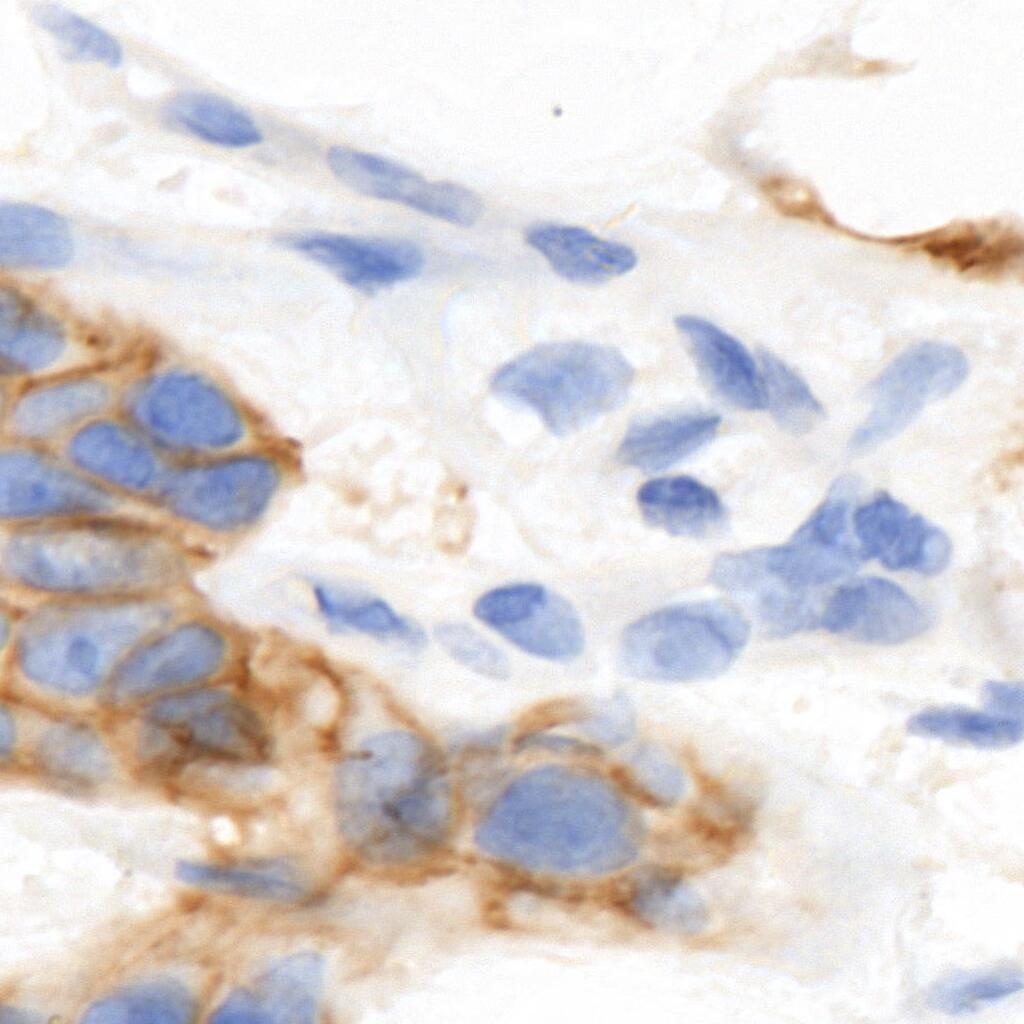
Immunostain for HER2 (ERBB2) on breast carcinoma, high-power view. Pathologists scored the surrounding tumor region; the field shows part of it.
{"region_her2_ihc_score": "2+", "interpretation": "equivocal"}